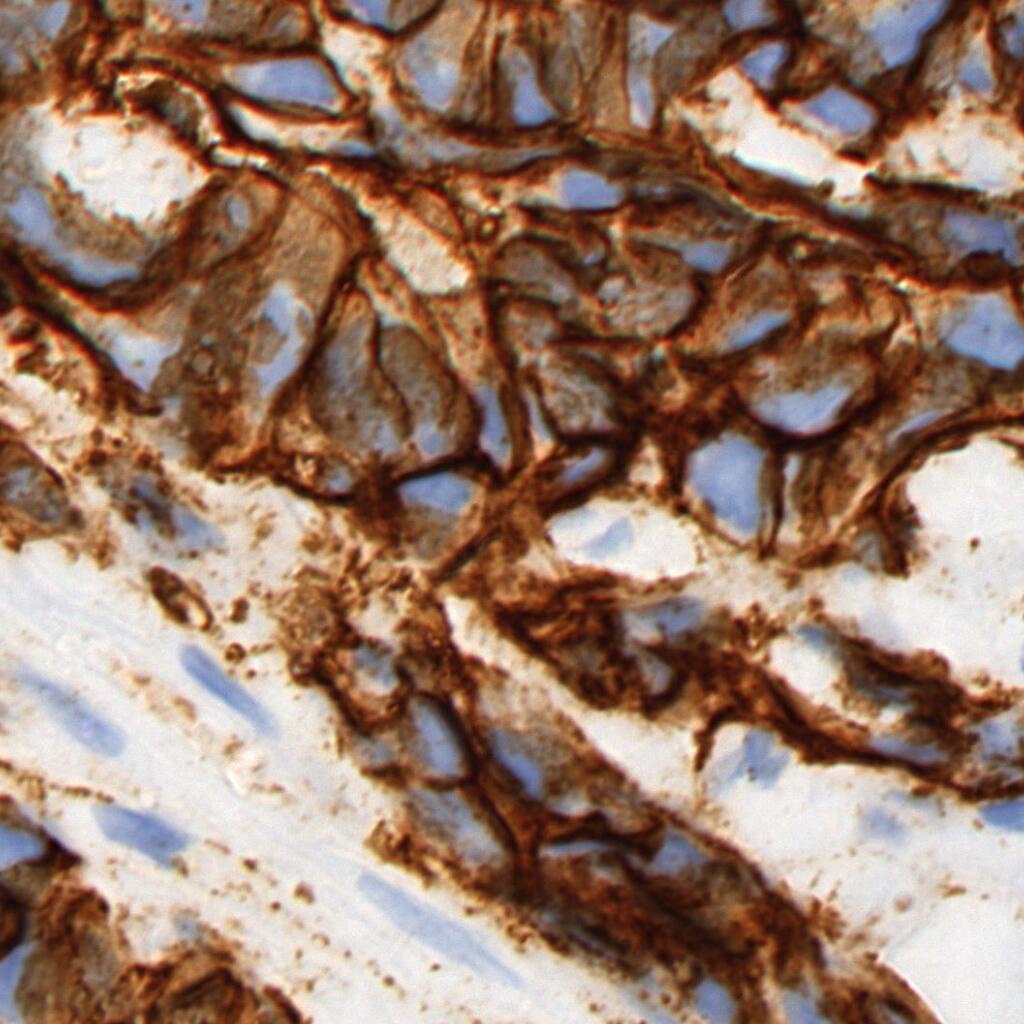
Immunostain for HER2 (ERBB2) on breast carcinoma, high-power view.
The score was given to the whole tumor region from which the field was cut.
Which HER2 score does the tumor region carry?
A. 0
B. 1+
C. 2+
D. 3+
D. 3+